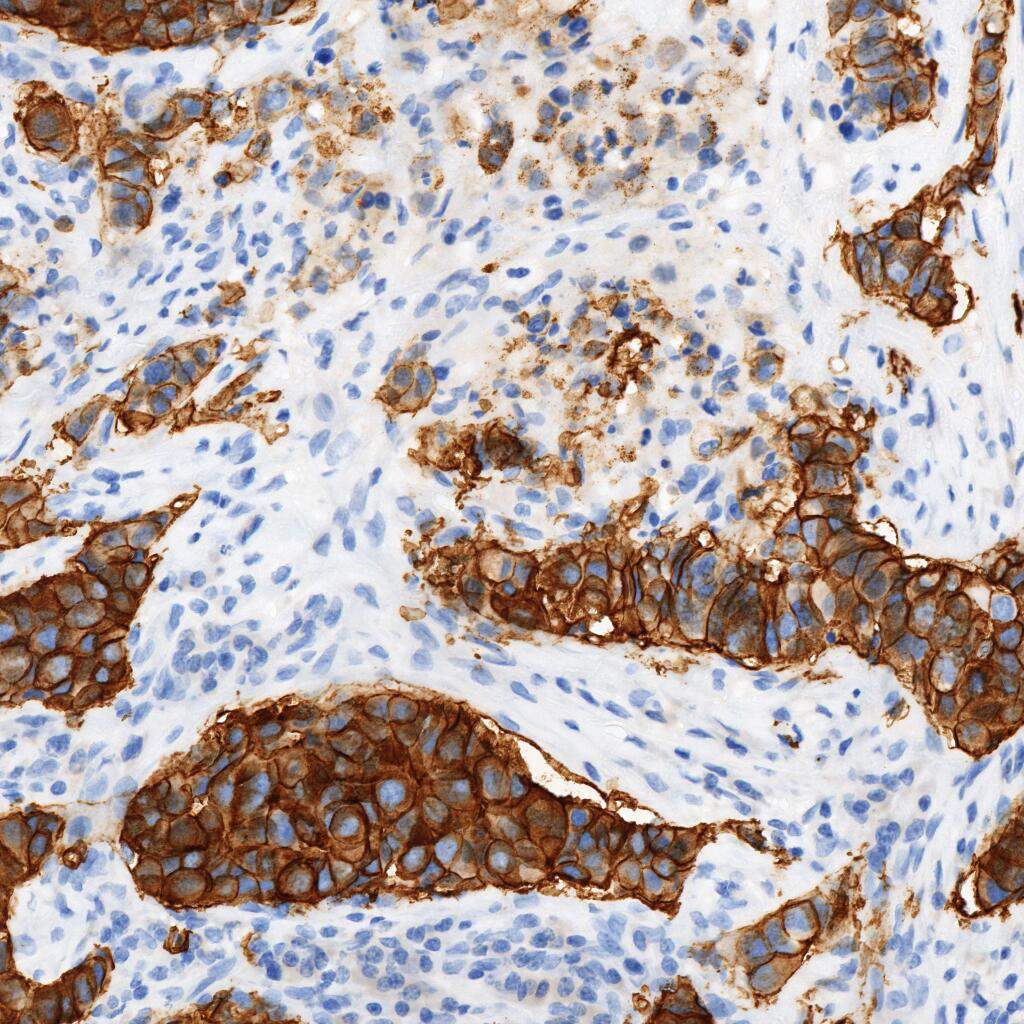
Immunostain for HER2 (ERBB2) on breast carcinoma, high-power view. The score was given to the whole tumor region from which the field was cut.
The region is positive for HER2 by immunohistochemistry (score 3+).